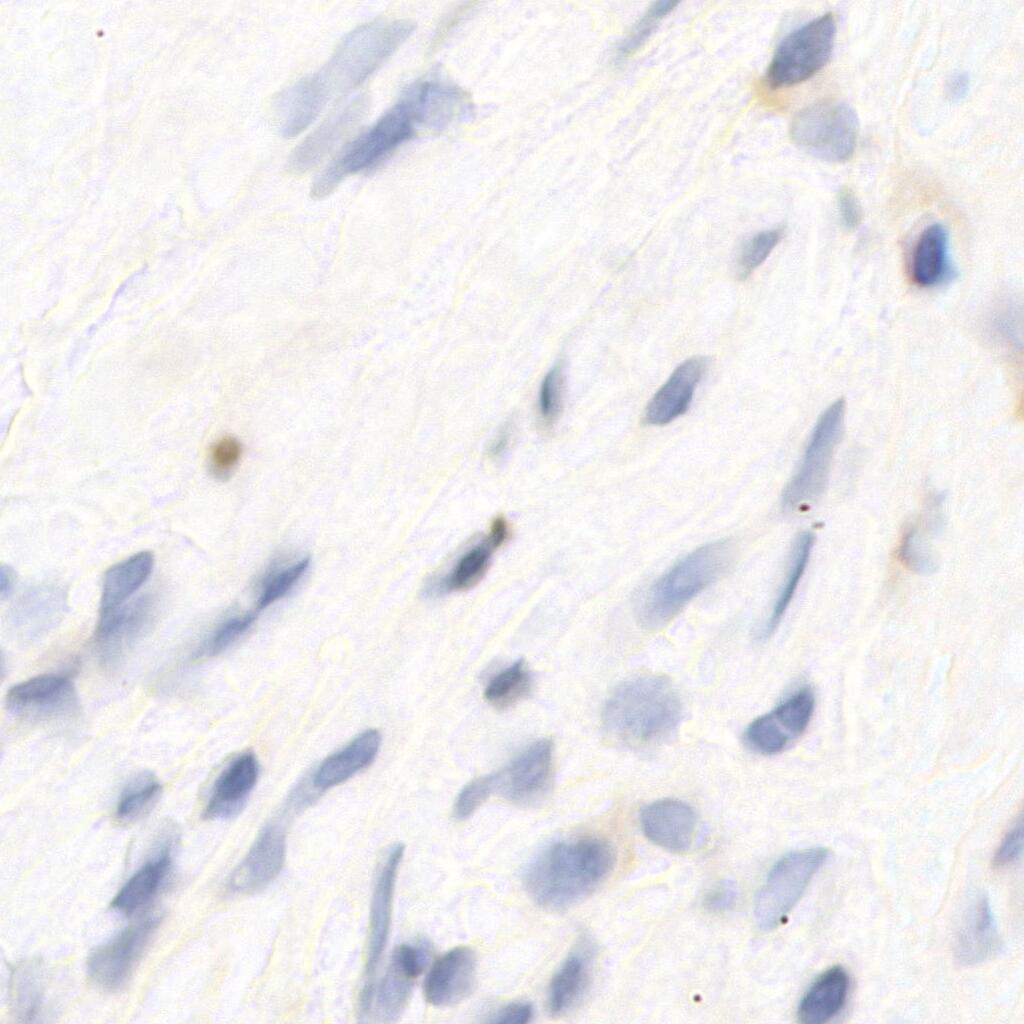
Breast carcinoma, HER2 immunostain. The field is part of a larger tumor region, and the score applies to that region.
IHC score of the tumor region: 0
Interpretation: negative